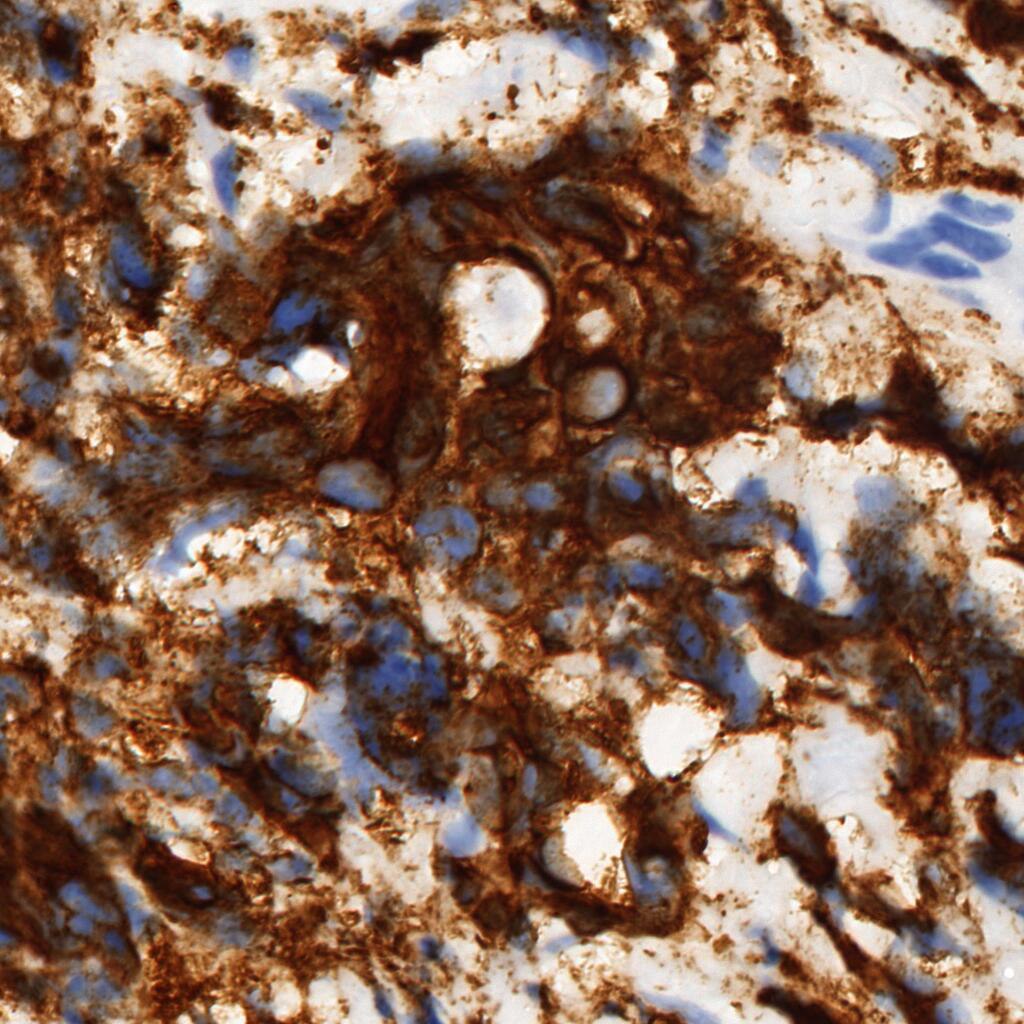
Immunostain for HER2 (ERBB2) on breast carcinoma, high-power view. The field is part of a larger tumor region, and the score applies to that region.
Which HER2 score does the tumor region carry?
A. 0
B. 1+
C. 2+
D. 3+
D. 3+